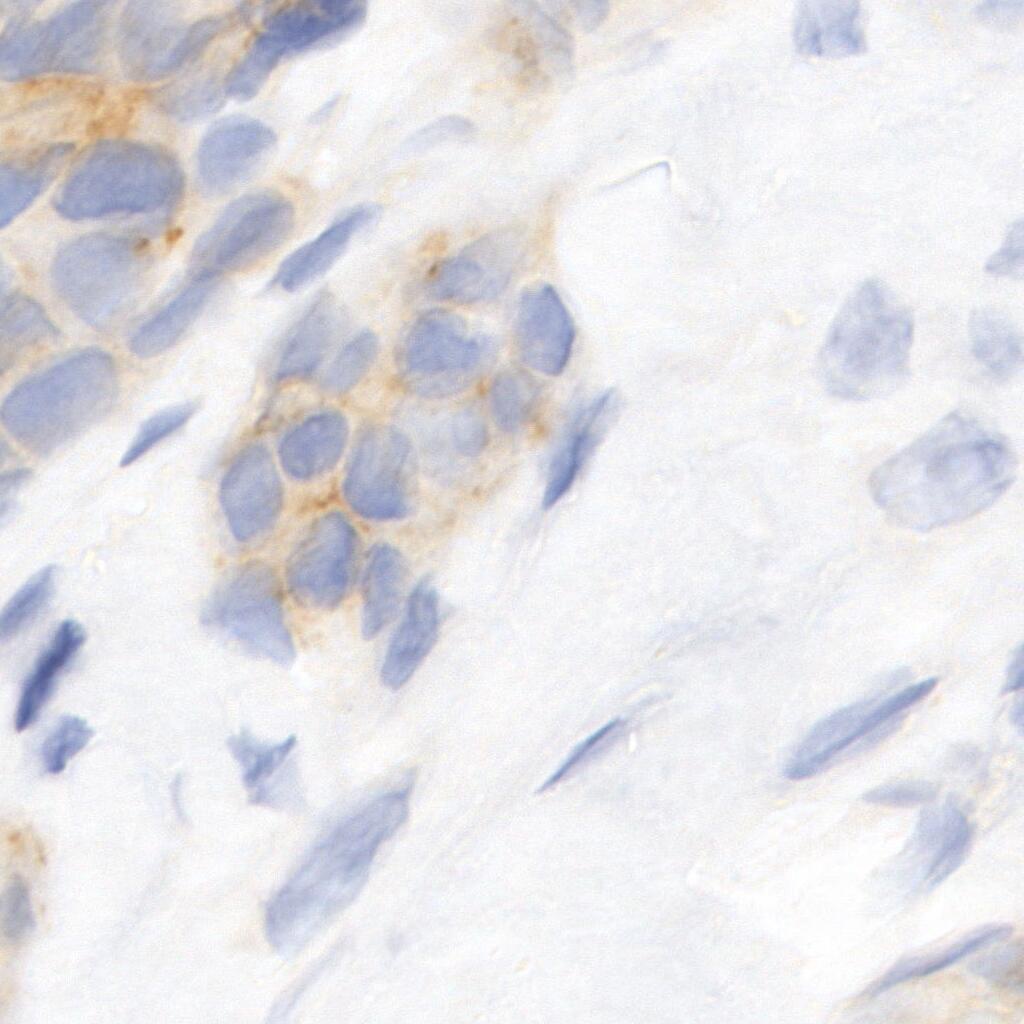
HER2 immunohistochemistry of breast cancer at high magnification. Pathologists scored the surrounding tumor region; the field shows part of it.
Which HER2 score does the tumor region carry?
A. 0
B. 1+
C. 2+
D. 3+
B. 1+